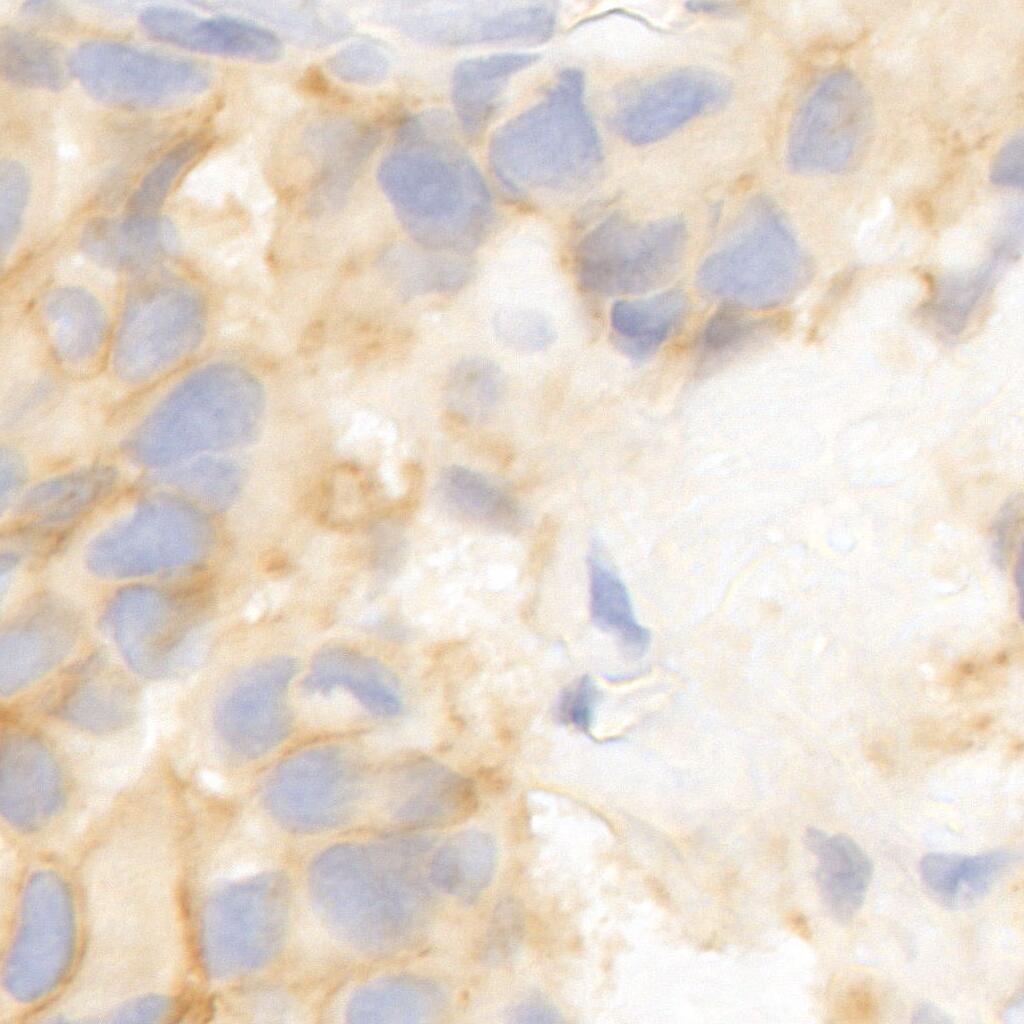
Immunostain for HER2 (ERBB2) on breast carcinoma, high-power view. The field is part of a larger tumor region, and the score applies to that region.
Region's HER2 IHC score: 1+ (negative).